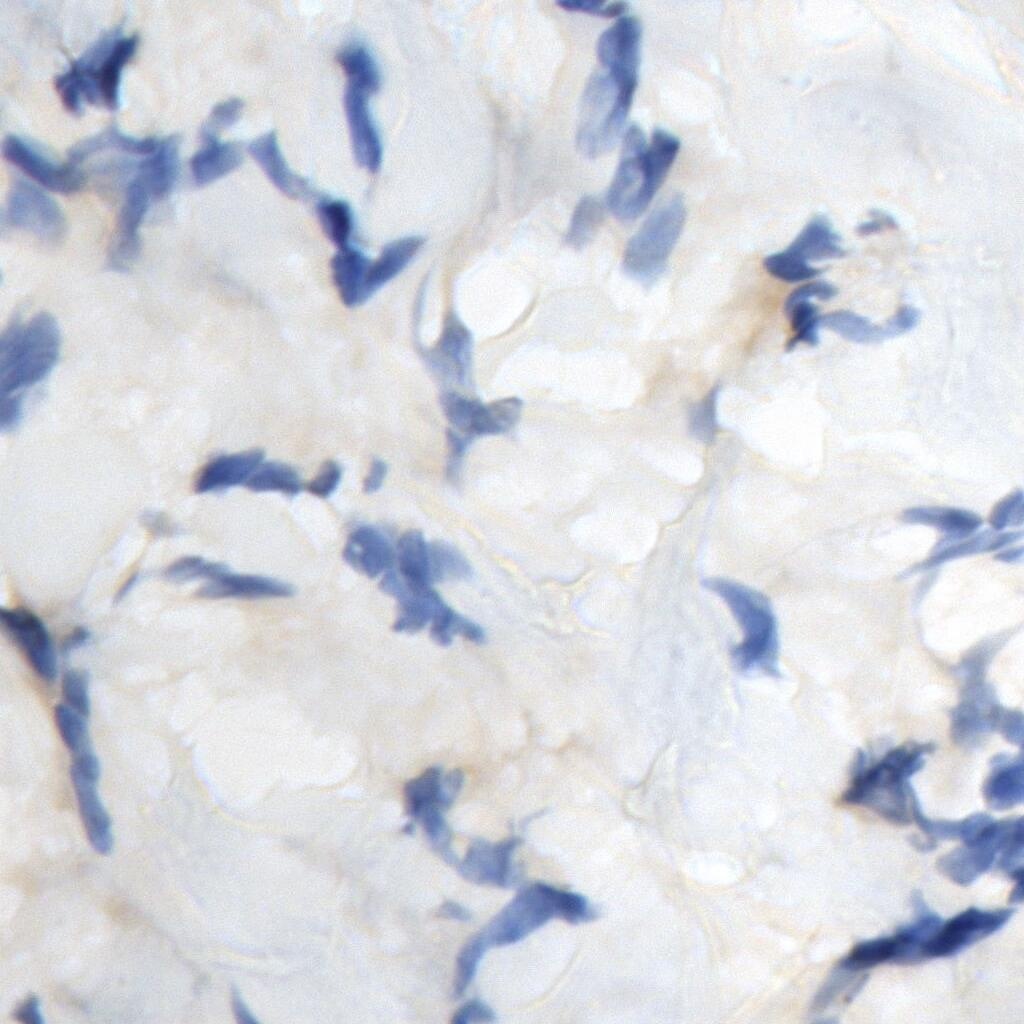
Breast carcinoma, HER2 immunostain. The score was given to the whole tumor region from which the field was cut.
The region is negative for HER2 by immunohistochemistry (score 0). A patient's HER2 score is read over the whole tumor, not one field.